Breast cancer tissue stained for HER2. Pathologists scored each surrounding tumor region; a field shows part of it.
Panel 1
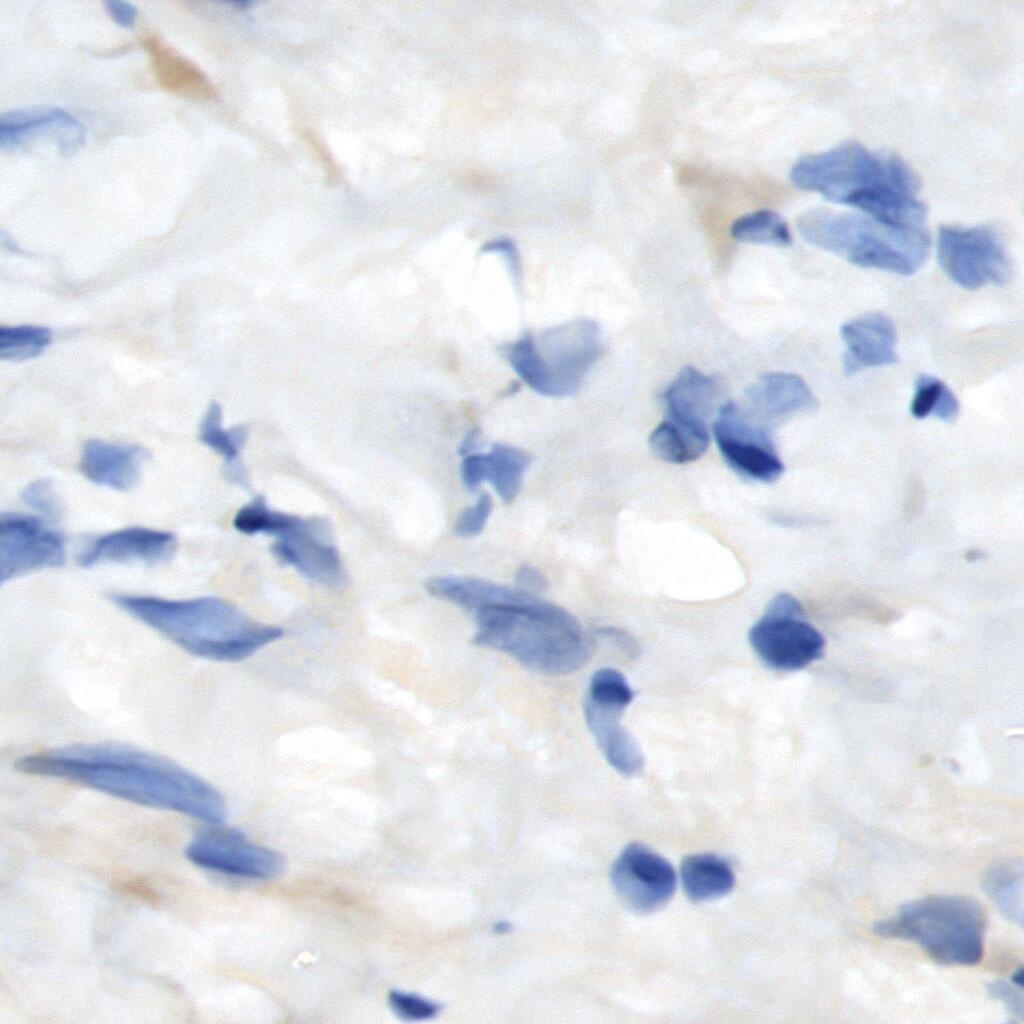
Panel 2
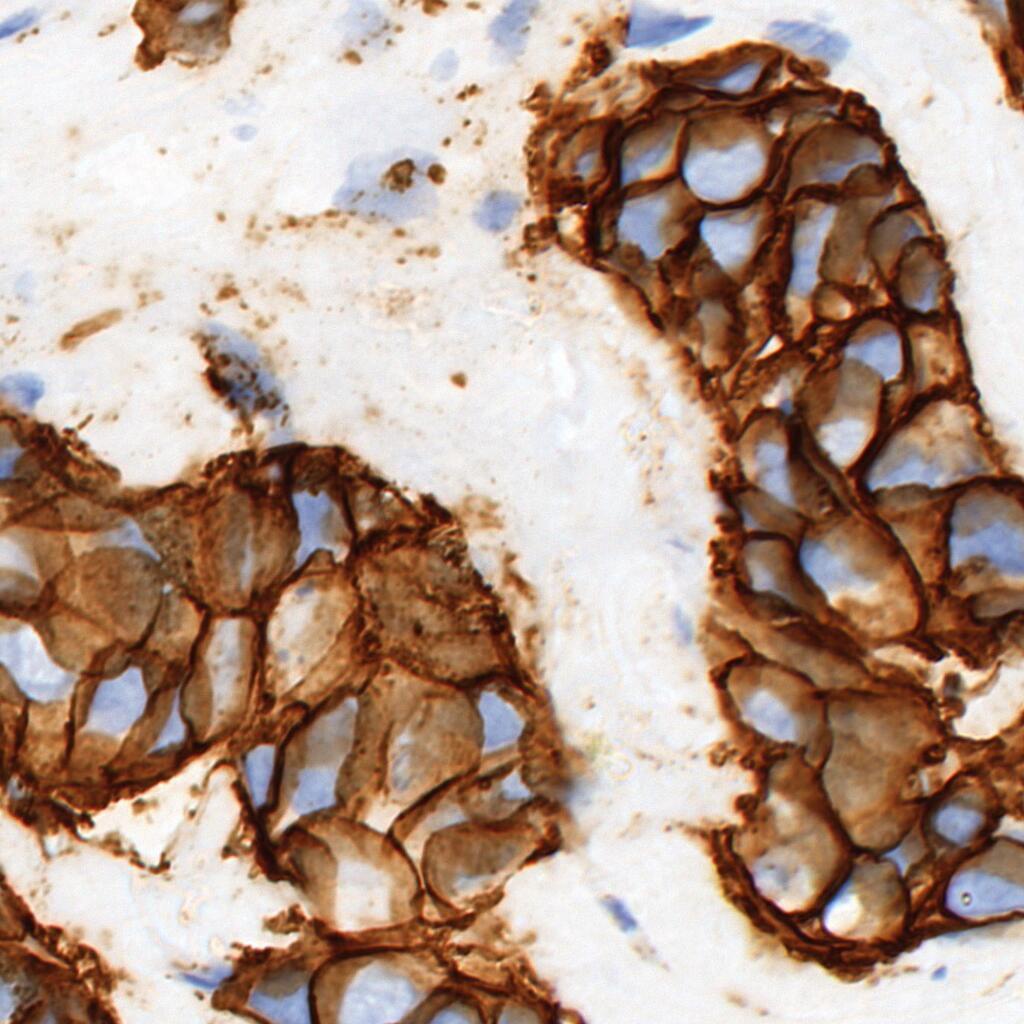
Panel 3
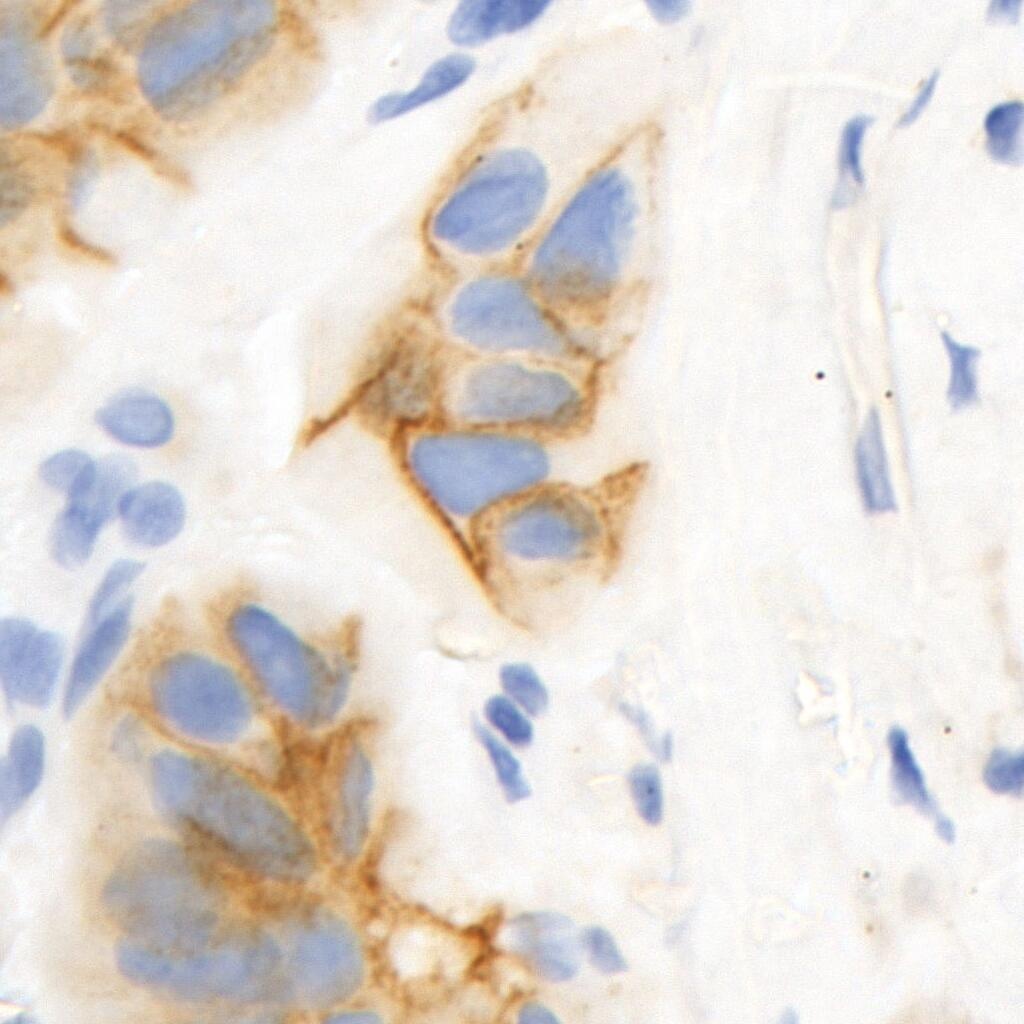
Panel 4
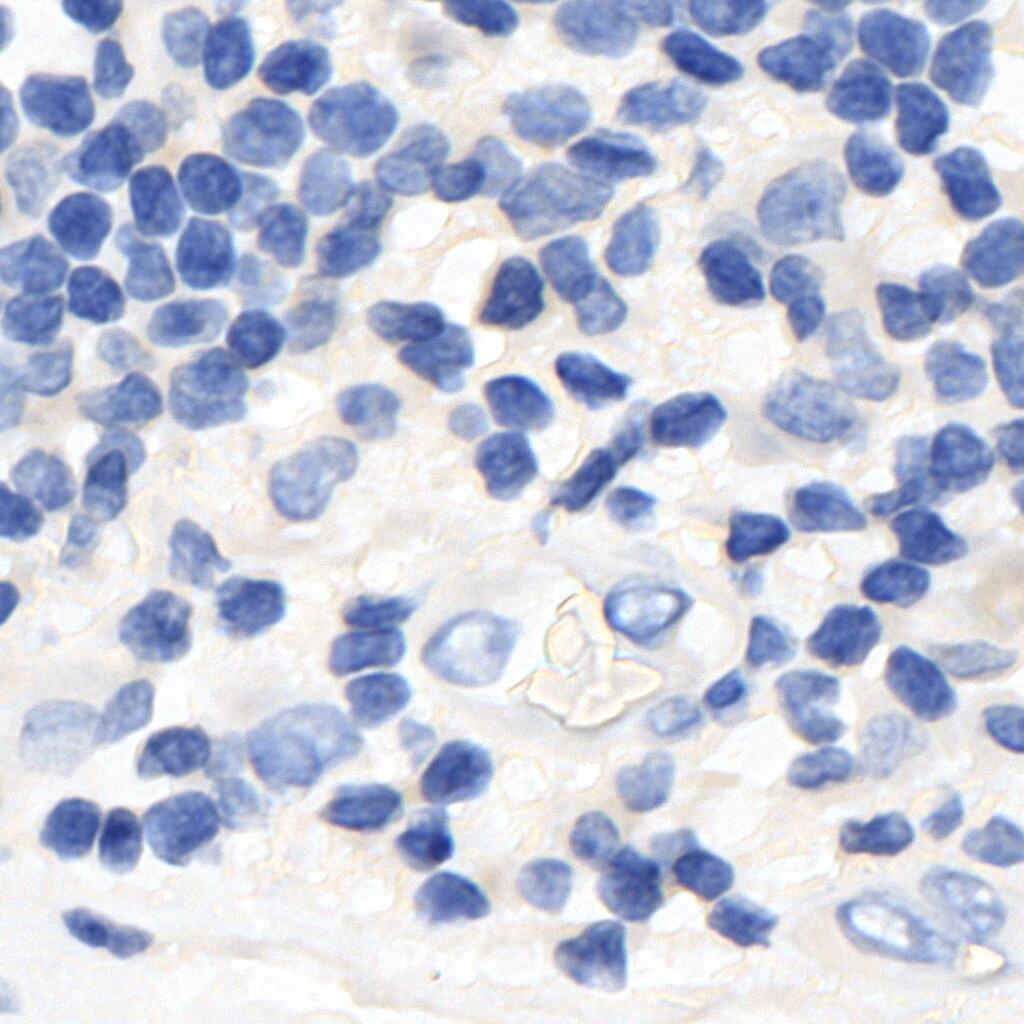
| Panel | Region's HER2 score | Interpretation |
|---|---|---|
| 1 | 0 | negative |
| 2 | 3+ | positive |
| 3 | 2+ | equivocal |
| 4 | 0 | negative |